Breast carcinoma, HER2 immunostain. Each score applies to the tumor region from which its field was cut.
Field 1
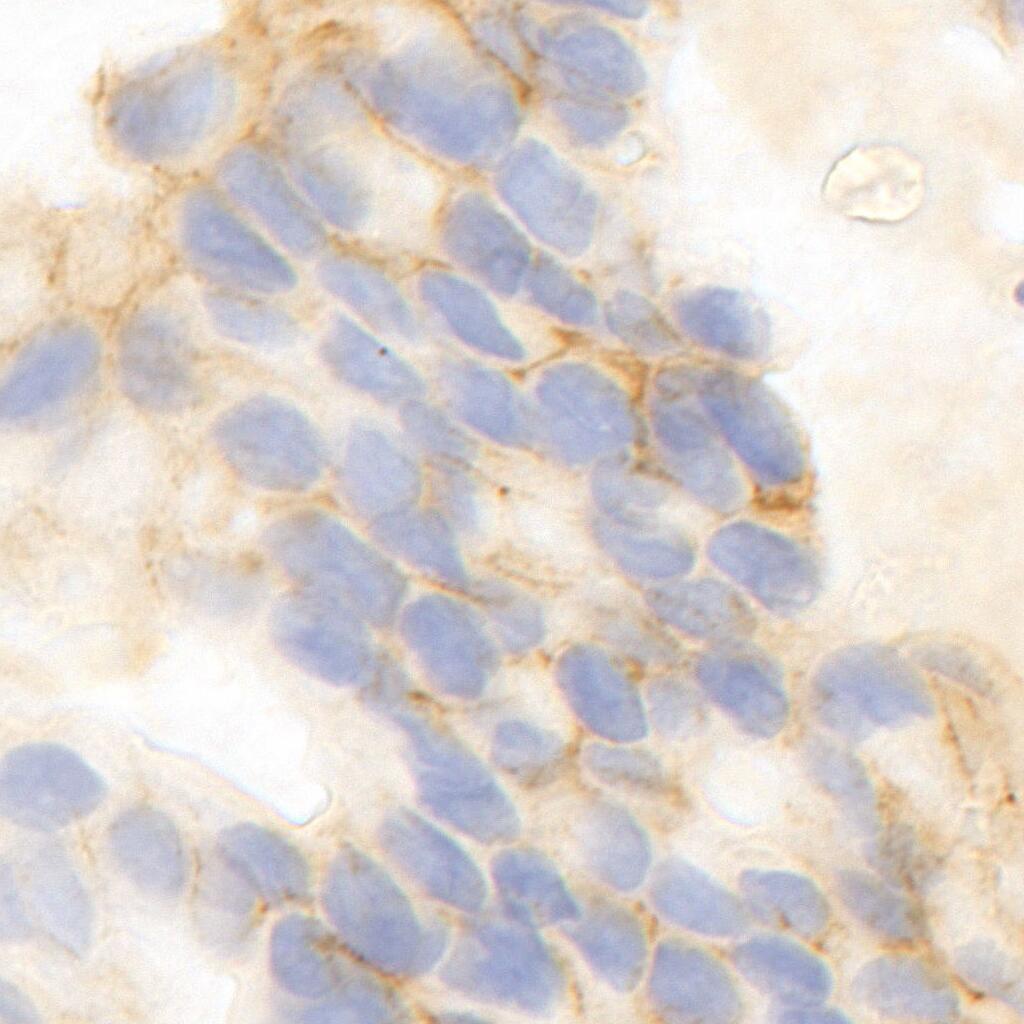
{"region_her2_score": "1+", "interpretation": "negative"}
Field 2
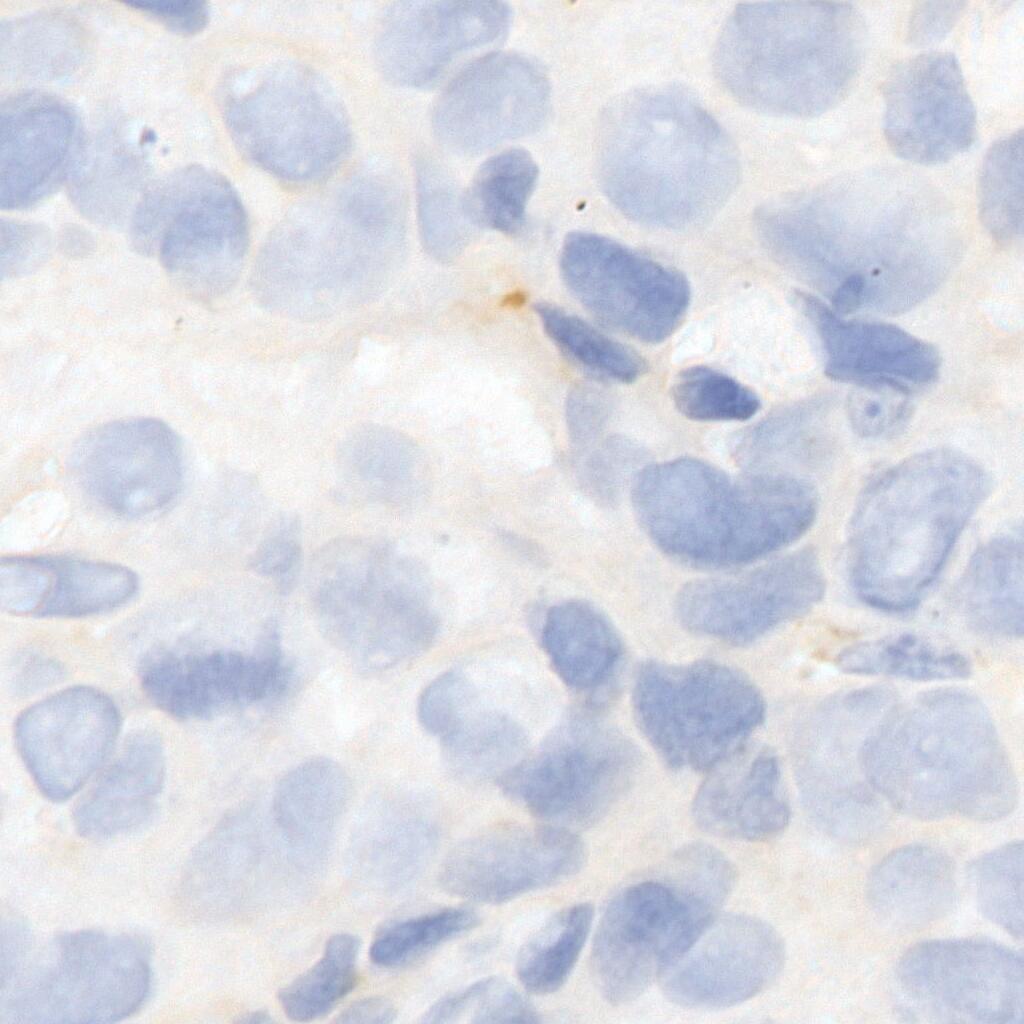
{"region_her2_ihc_score": "0", "interpretation": "negative"}